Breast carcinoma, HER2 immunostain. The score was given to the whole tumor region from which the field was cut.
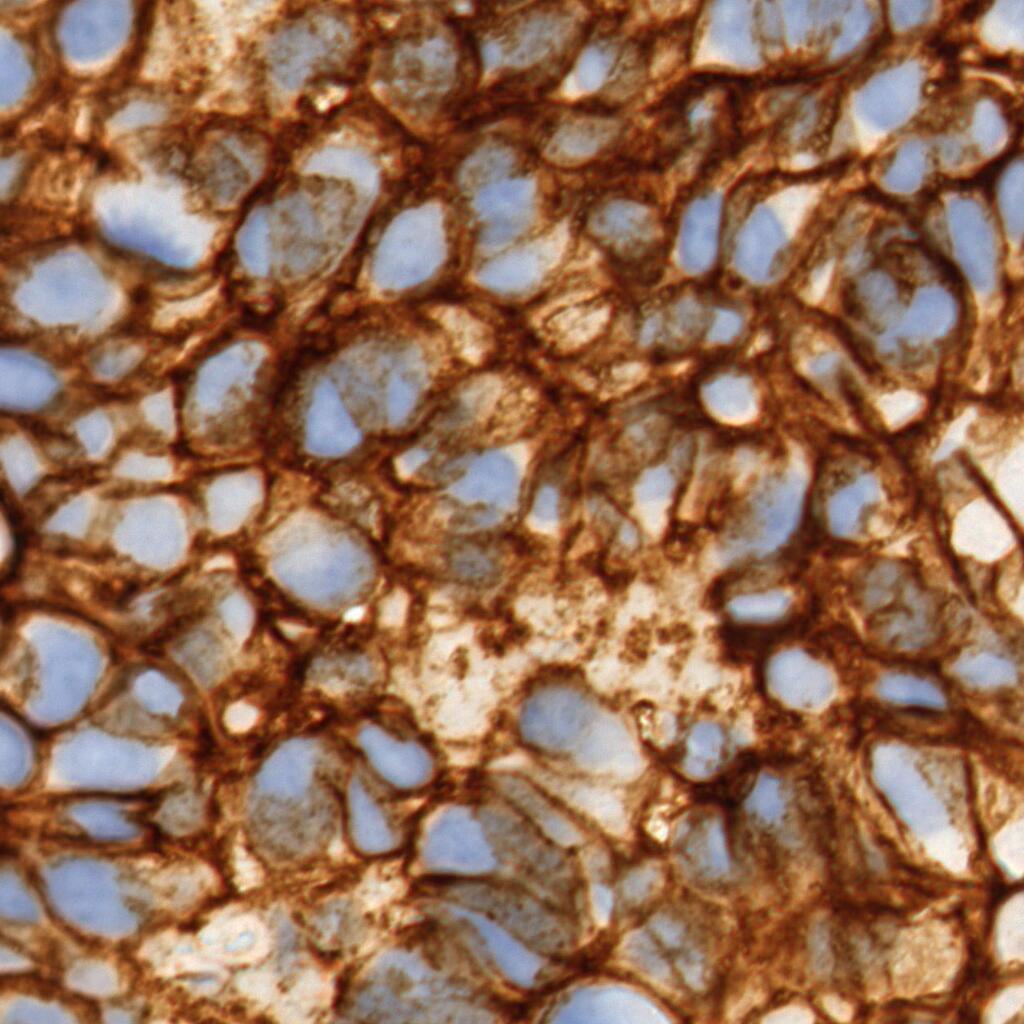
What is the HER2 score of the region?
HER2 score of the region: 3+, positive.